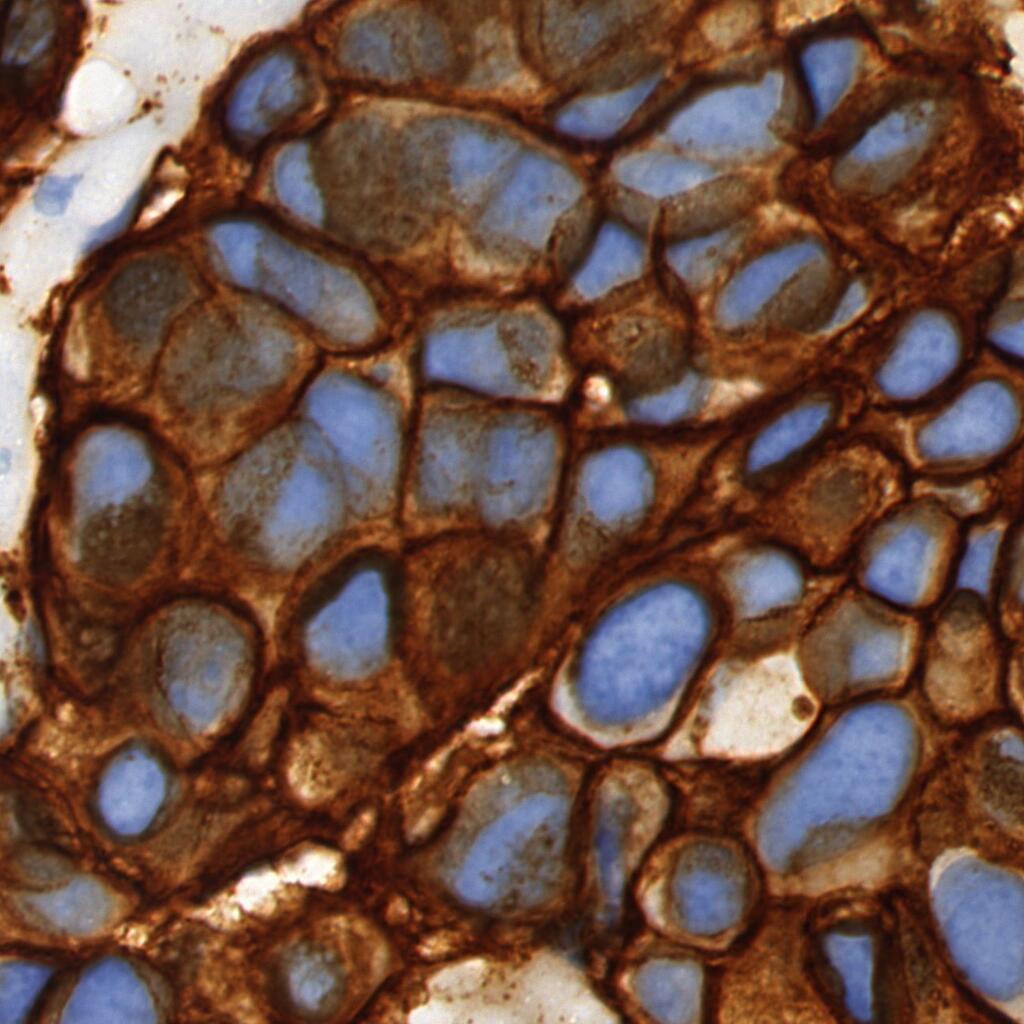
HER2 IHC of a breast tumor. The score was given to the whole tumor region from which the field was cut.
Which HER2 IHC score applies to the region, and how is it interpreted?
IHC score of the tumor region: 3+ (positive).